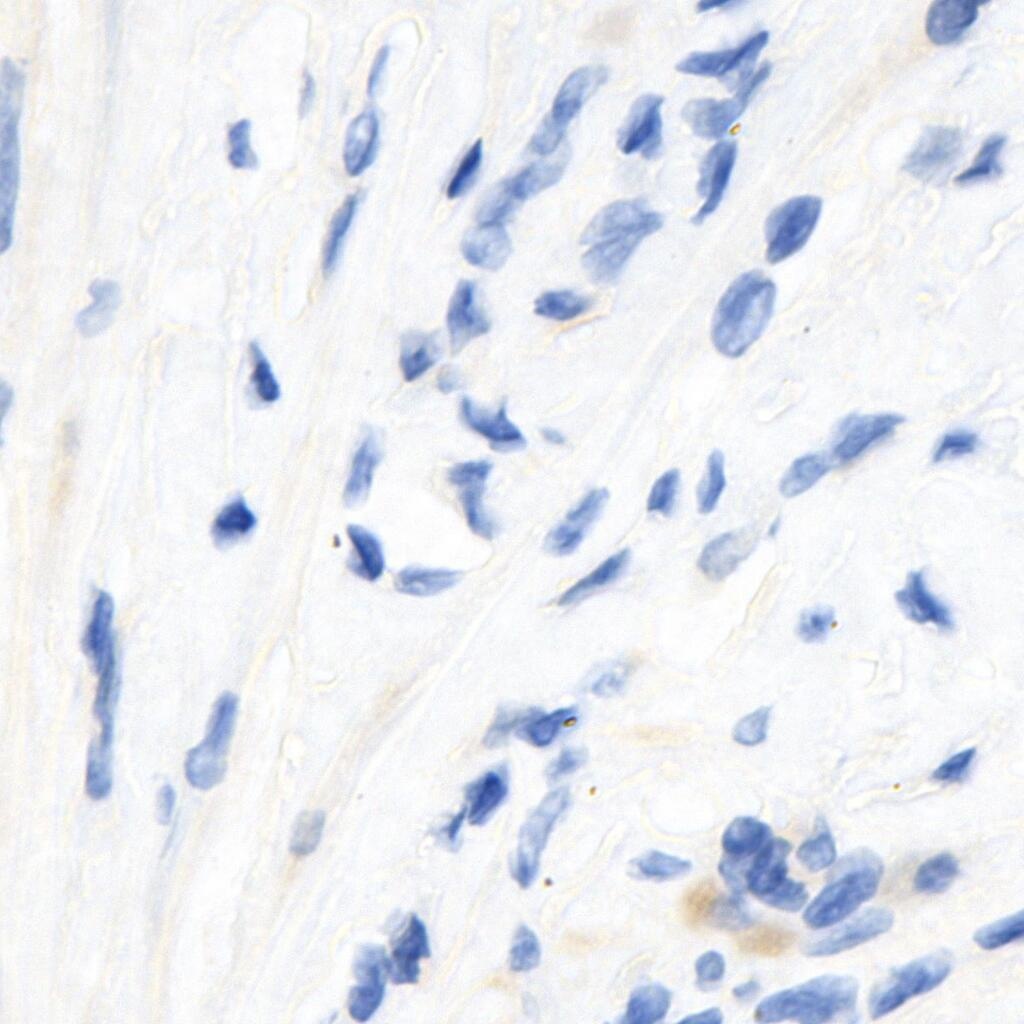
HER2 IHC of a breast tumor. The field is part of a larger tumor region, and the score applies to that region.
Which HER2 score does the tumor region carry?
HER2 score of the region: 0 (negative).